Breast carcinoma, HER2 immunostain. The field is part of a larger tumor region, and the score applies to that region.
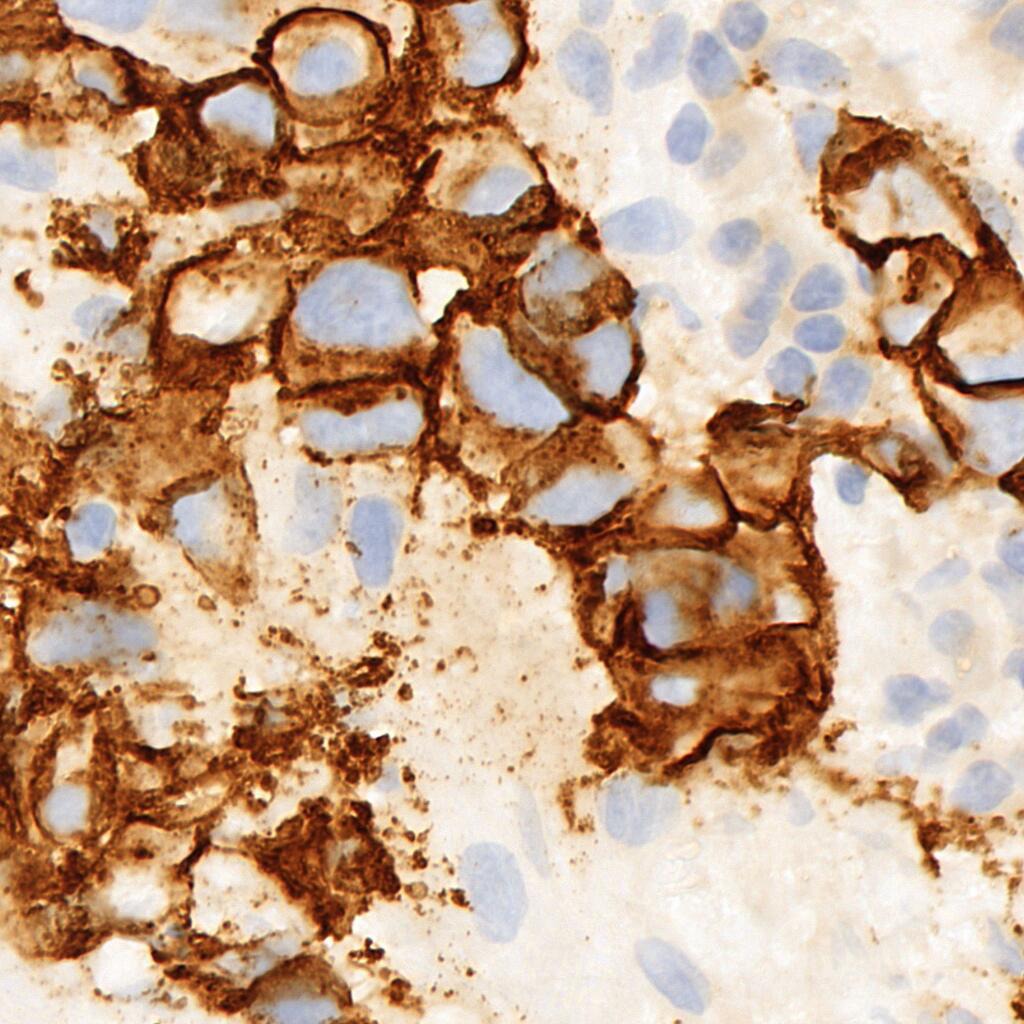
IHC score of the tumor region: 3+
Interpretation: positive